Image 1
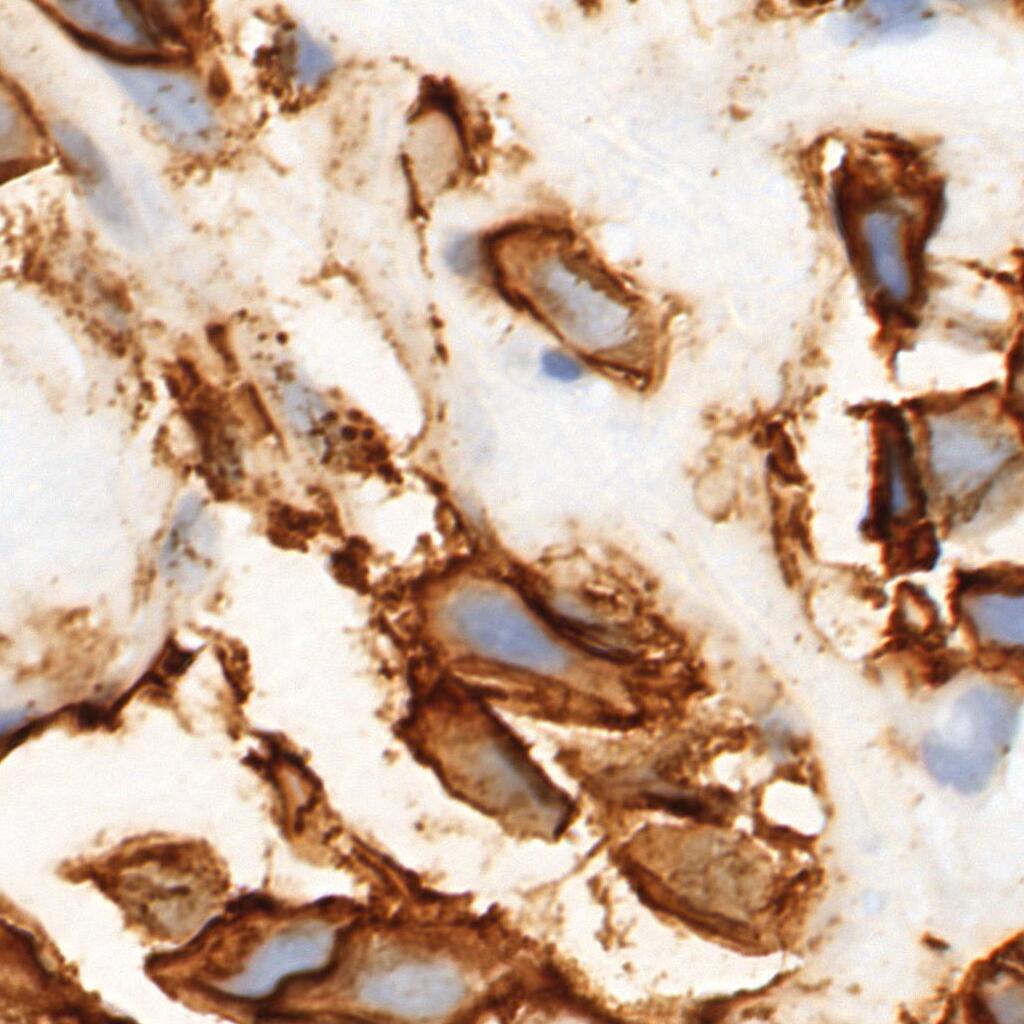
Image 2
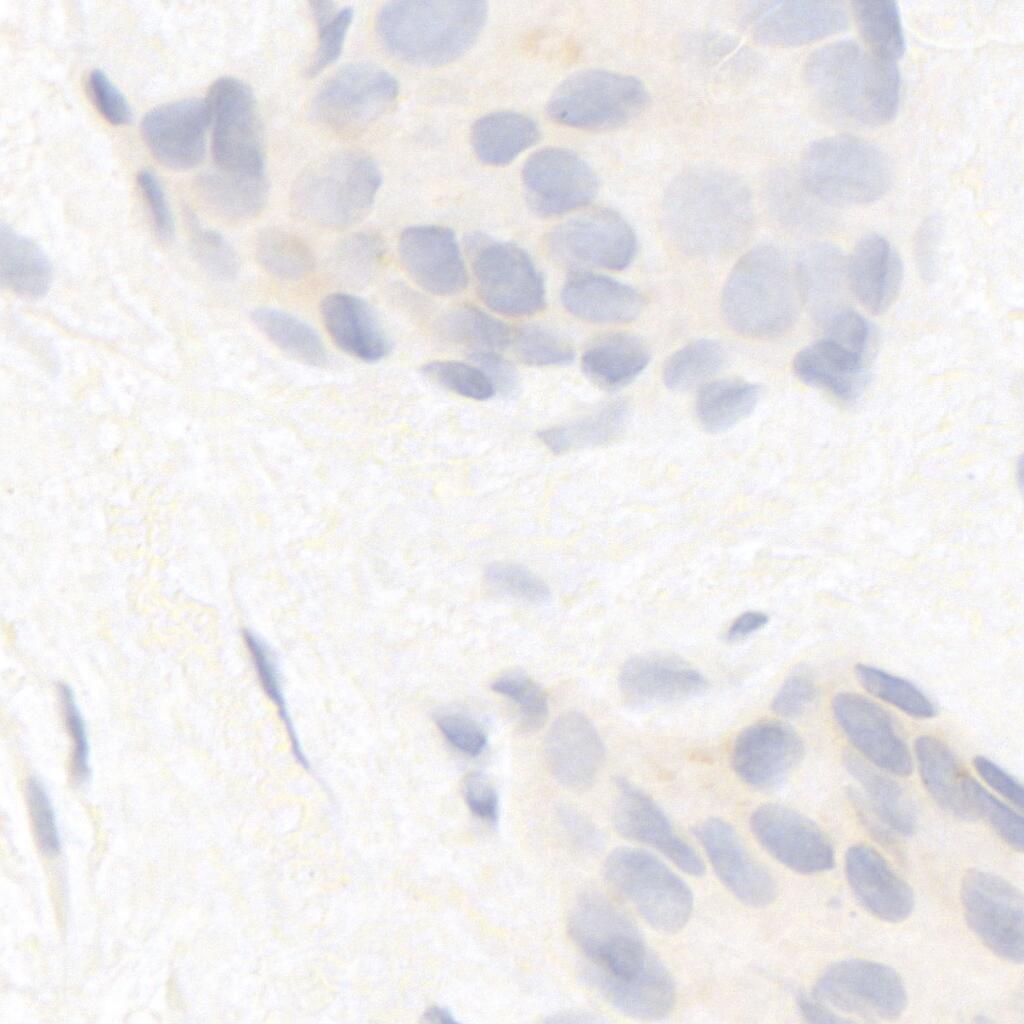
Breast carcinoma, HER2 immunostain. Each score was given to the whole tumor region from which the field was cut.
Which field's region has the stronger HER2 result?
The region of Image 1 (3+) scores higher than the region of Image 2 (0).
Image 1: positive.
Image 2: negative.